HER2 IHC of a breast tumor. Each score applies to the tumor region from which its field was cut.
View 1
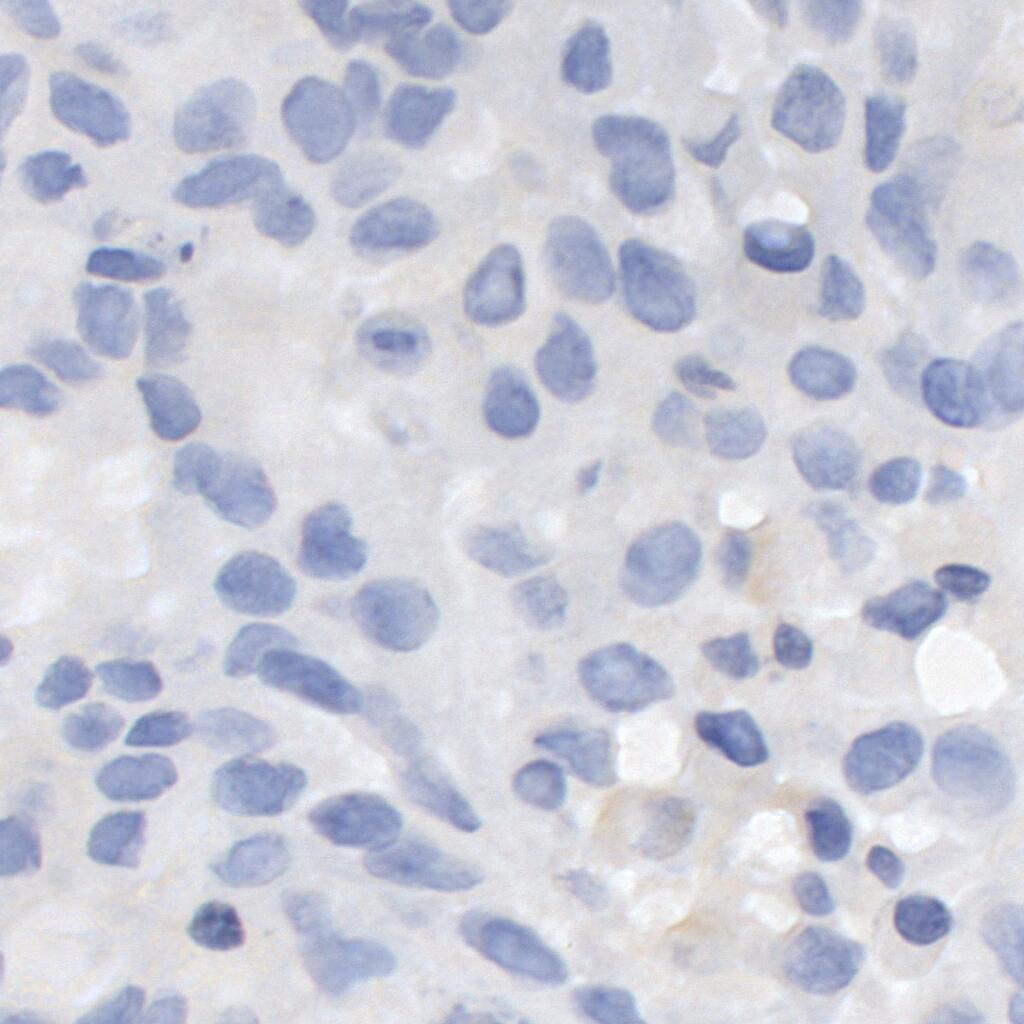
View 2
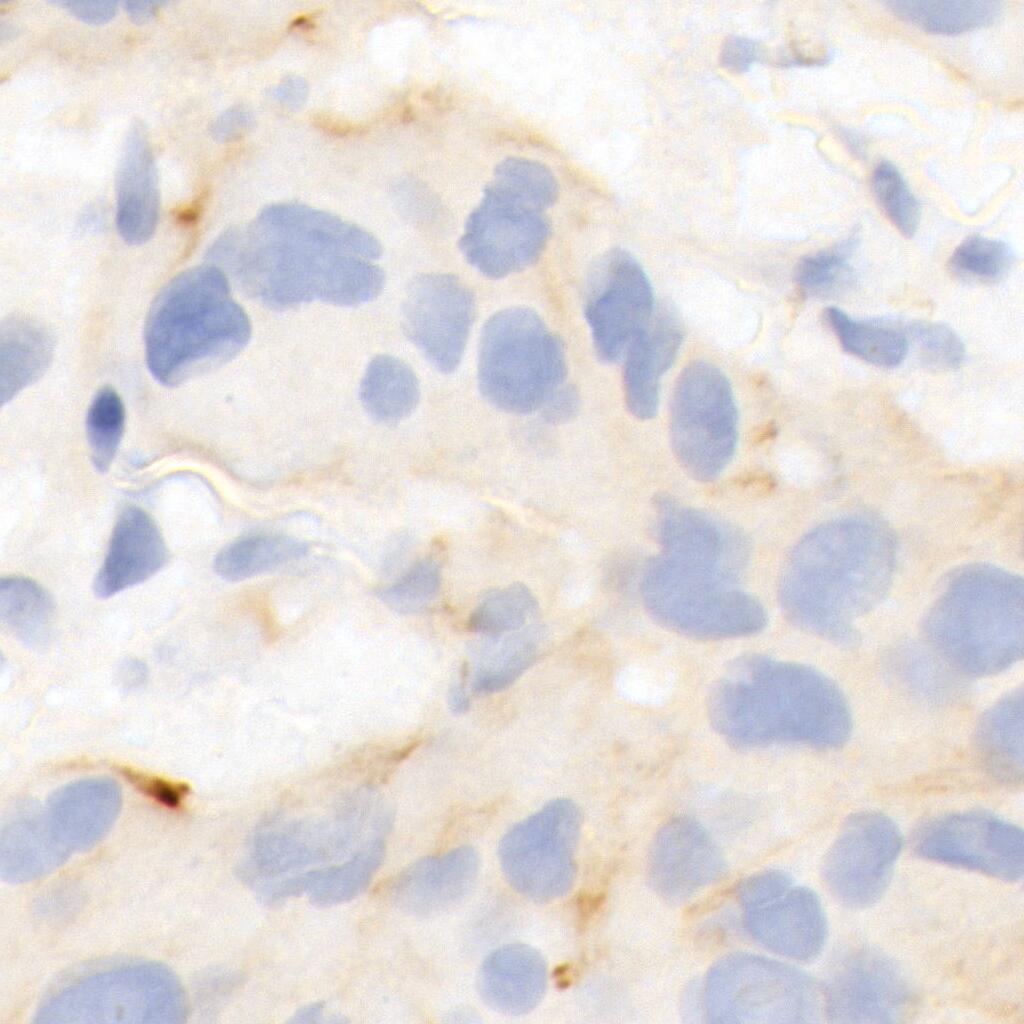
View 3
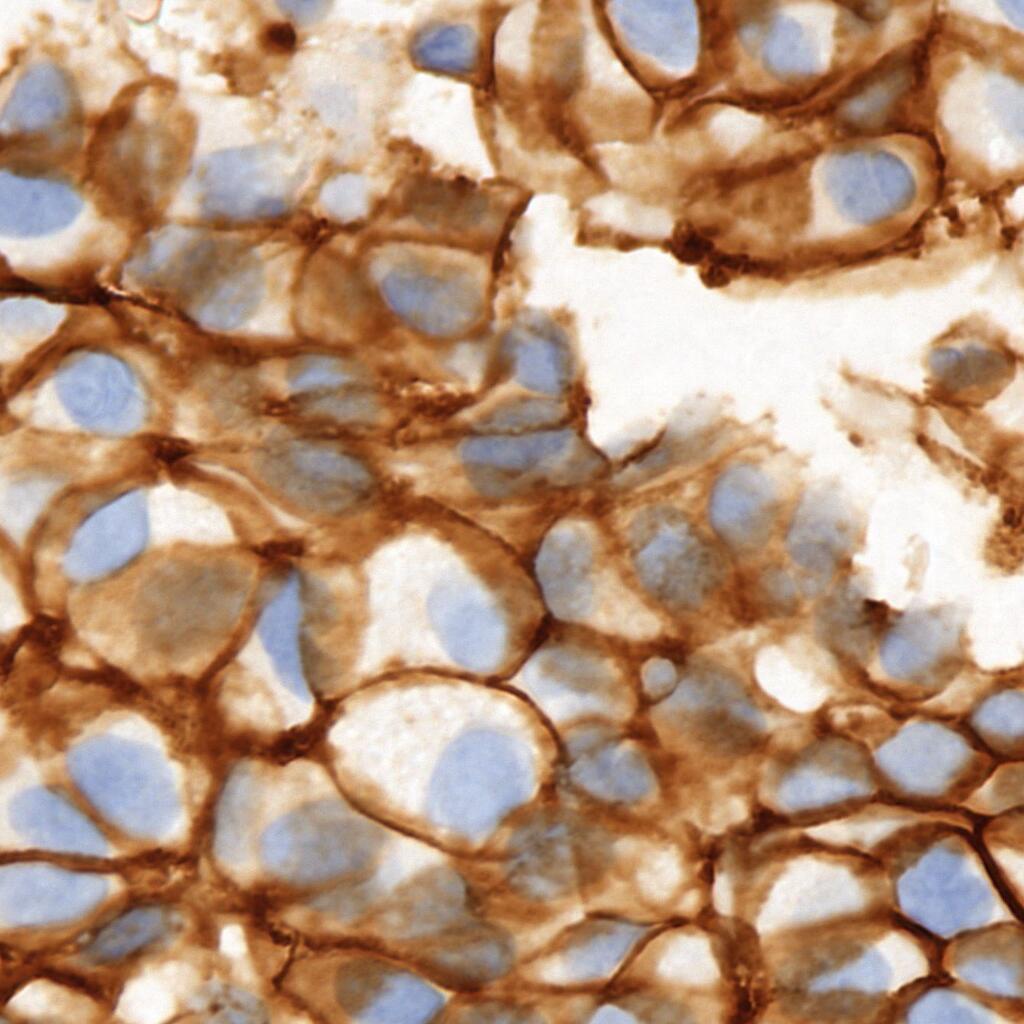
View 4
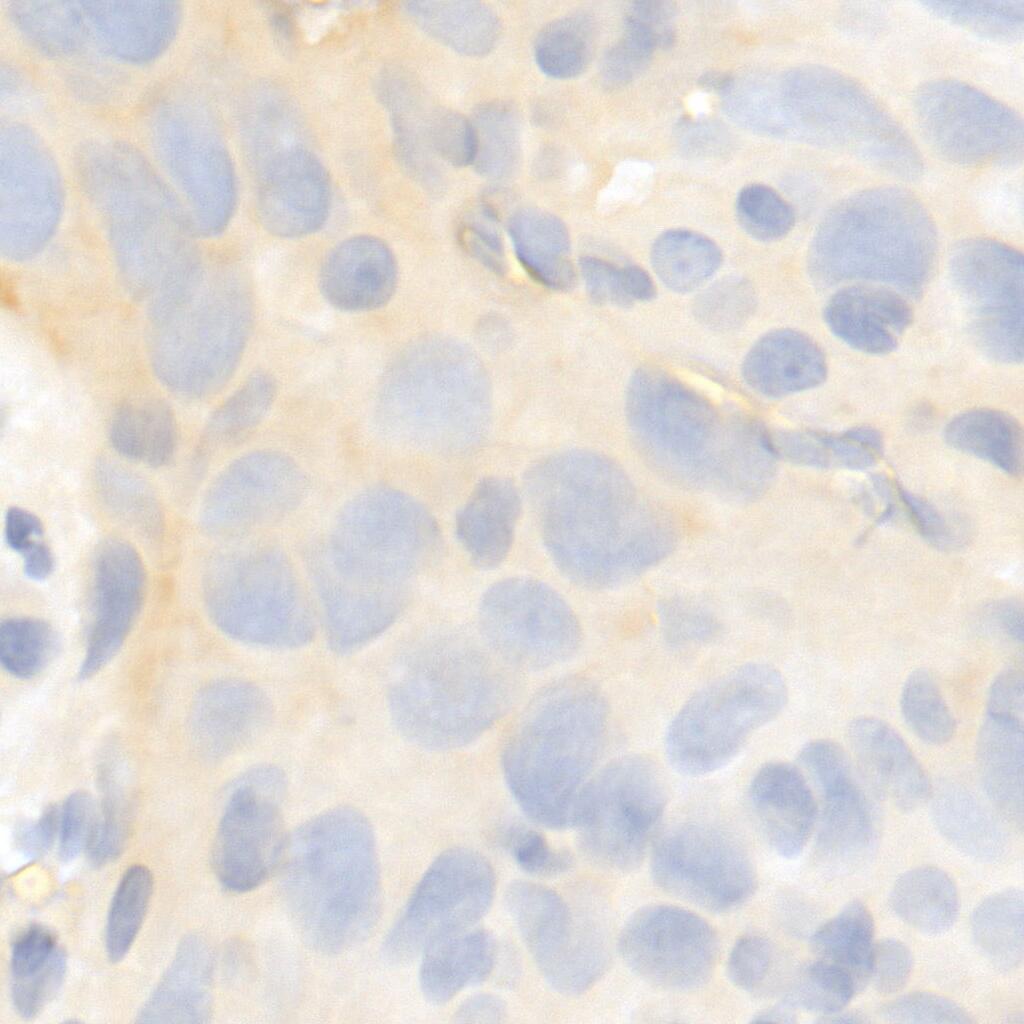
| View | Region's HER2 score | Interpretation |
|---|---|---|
| 1 | 0 | negative |
| 2 | 1+ | negative |
| 3 | 3+ | positive |
| 4 | 1+ | negative |